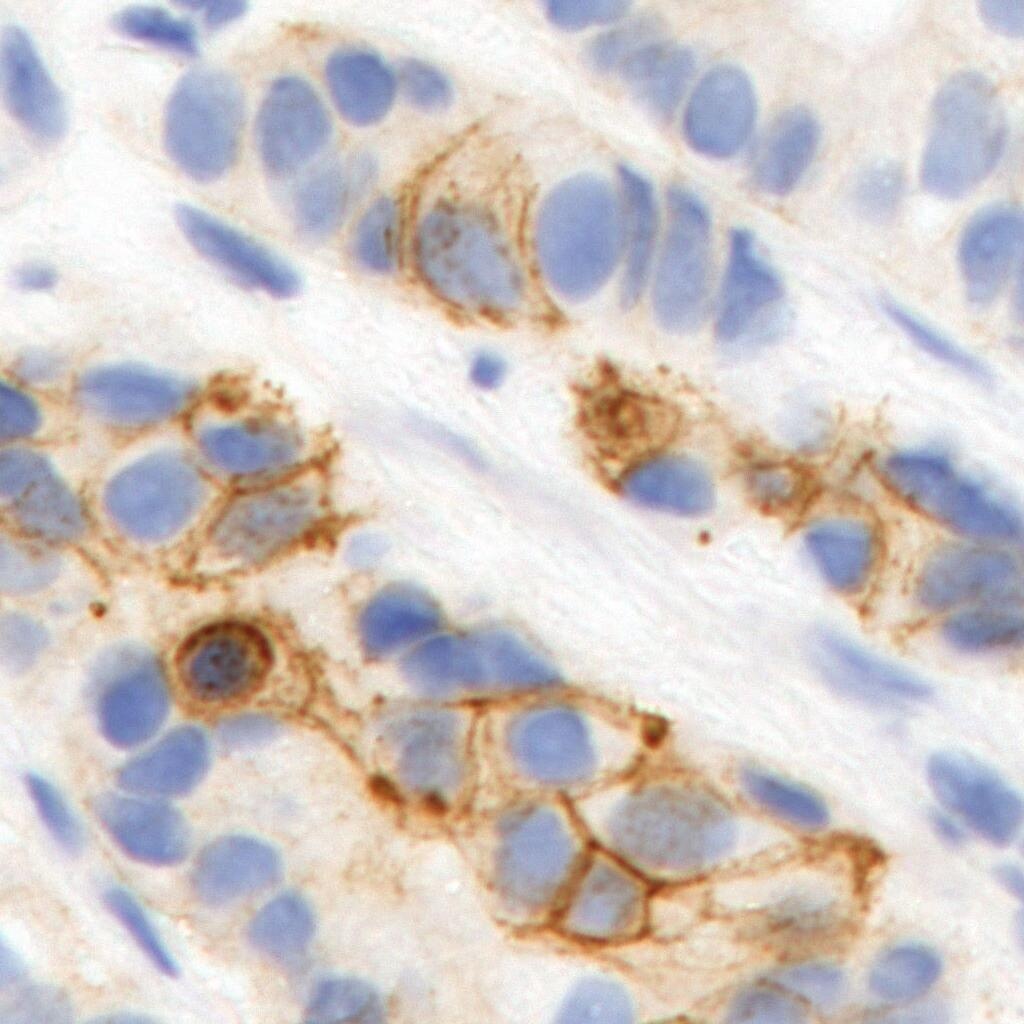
Breast cancer tissue stained for HER2.
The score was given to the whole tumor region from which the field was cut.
{"region_her2_score": "2+", "interpretation": "equivocal"}